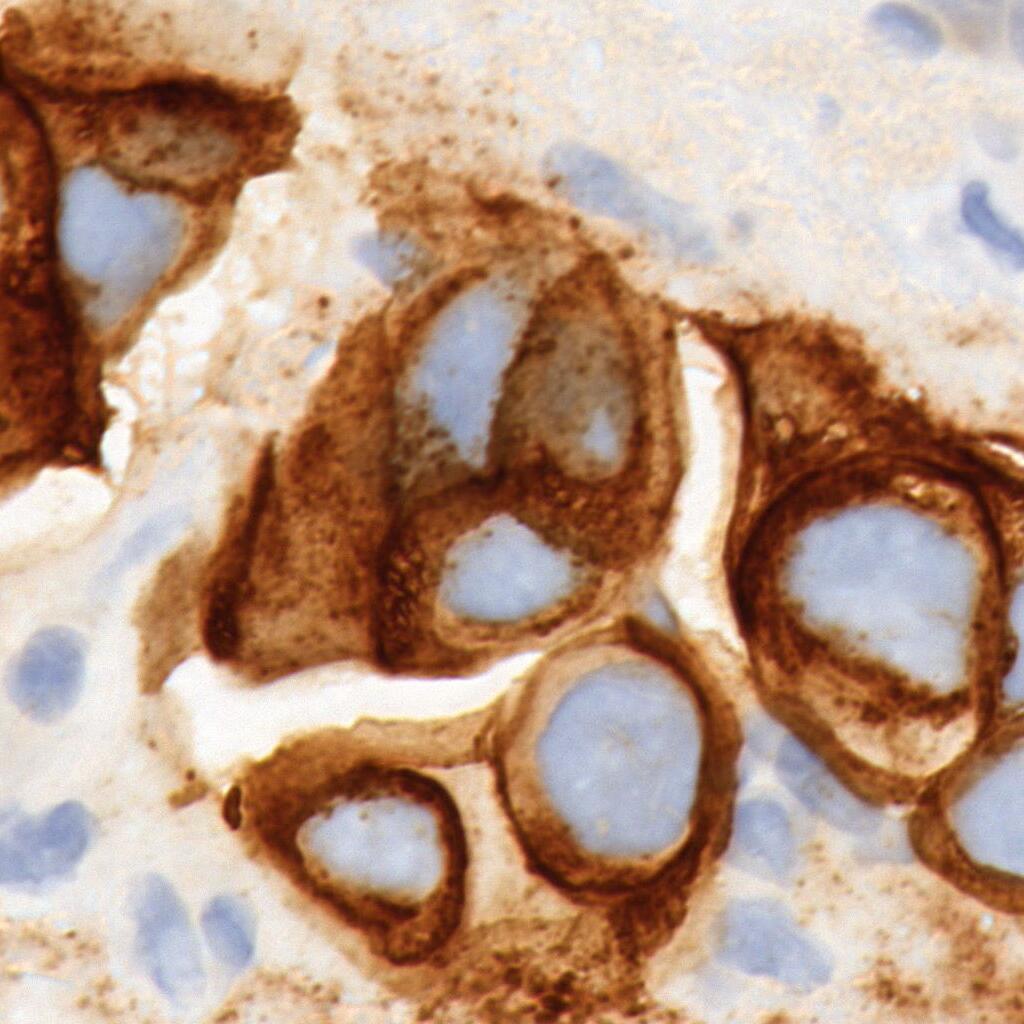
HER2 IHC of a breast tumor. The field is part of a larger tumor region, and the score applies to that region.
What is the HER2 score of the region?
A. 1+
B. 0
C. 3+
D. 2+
C. 3+